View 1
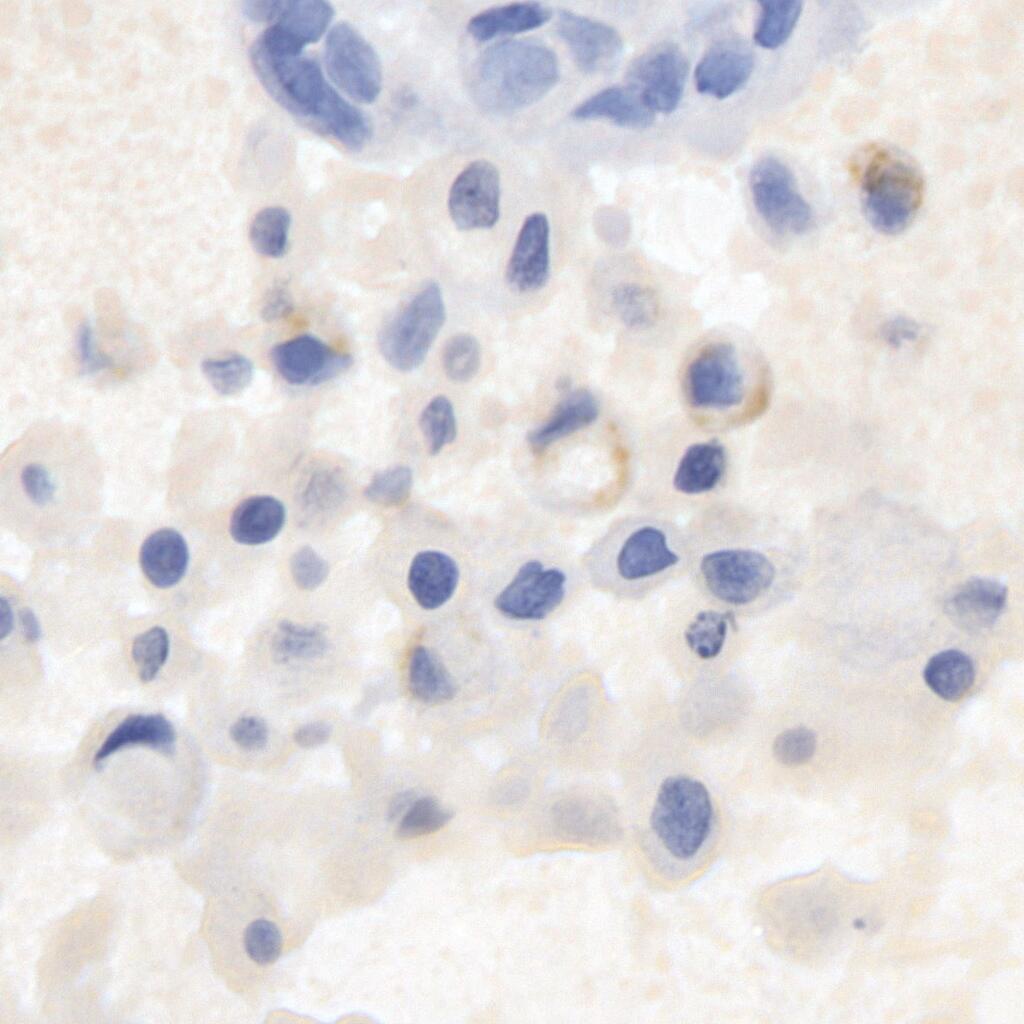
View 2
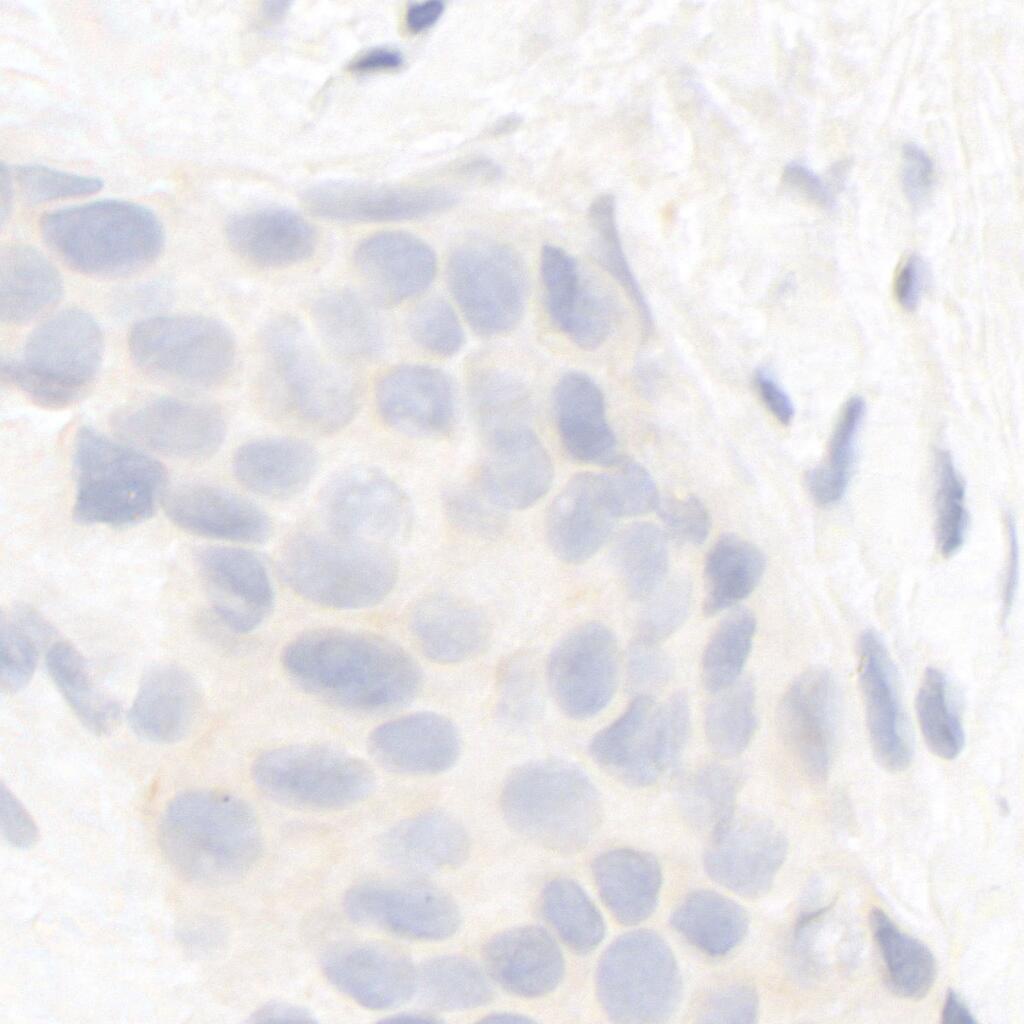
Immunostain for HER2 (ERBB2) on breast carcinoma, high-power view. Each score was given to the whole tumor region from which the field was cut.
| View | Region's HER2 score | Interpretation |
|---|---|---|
| 1 | 0 | negative |
| 2 | 0 | negative |